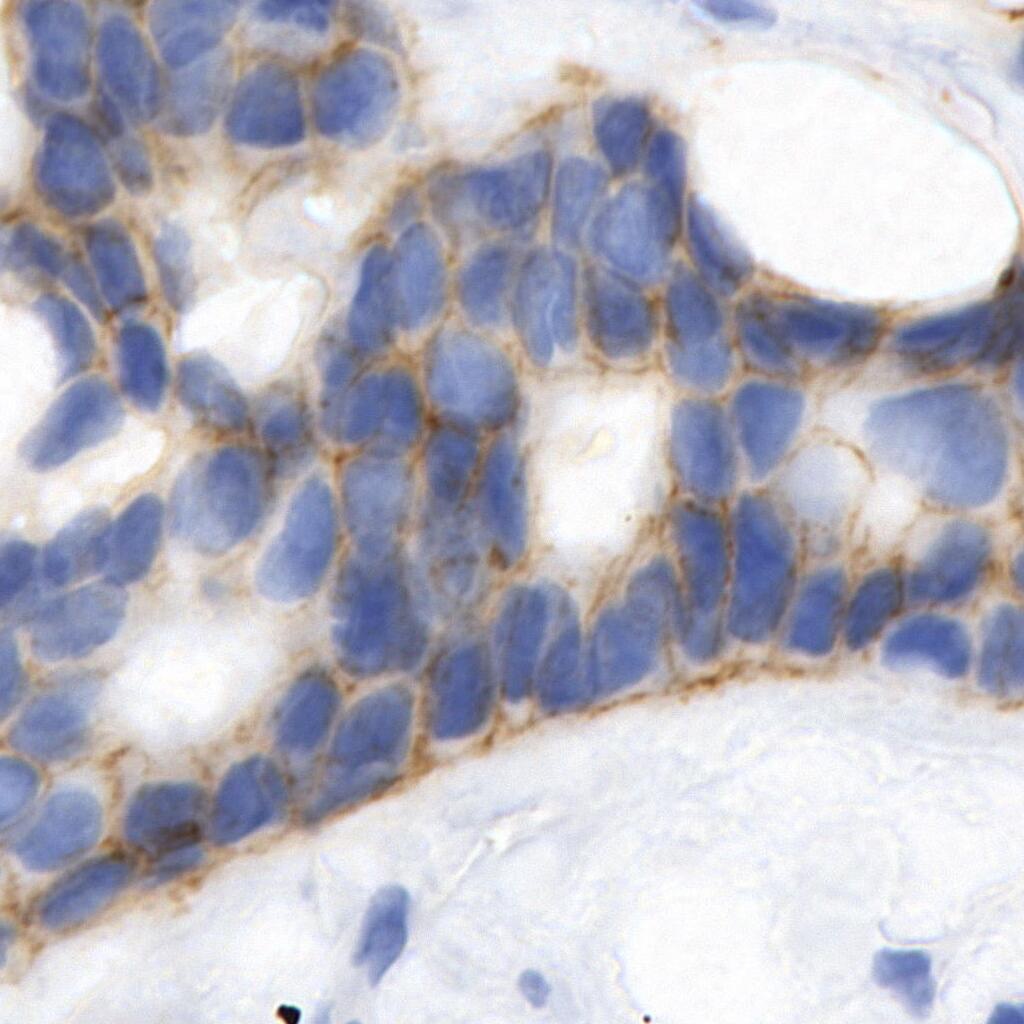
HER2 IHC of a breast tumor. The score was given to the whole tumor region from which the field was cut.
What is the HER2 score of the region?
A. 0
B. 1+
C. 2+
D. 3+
B. 1+